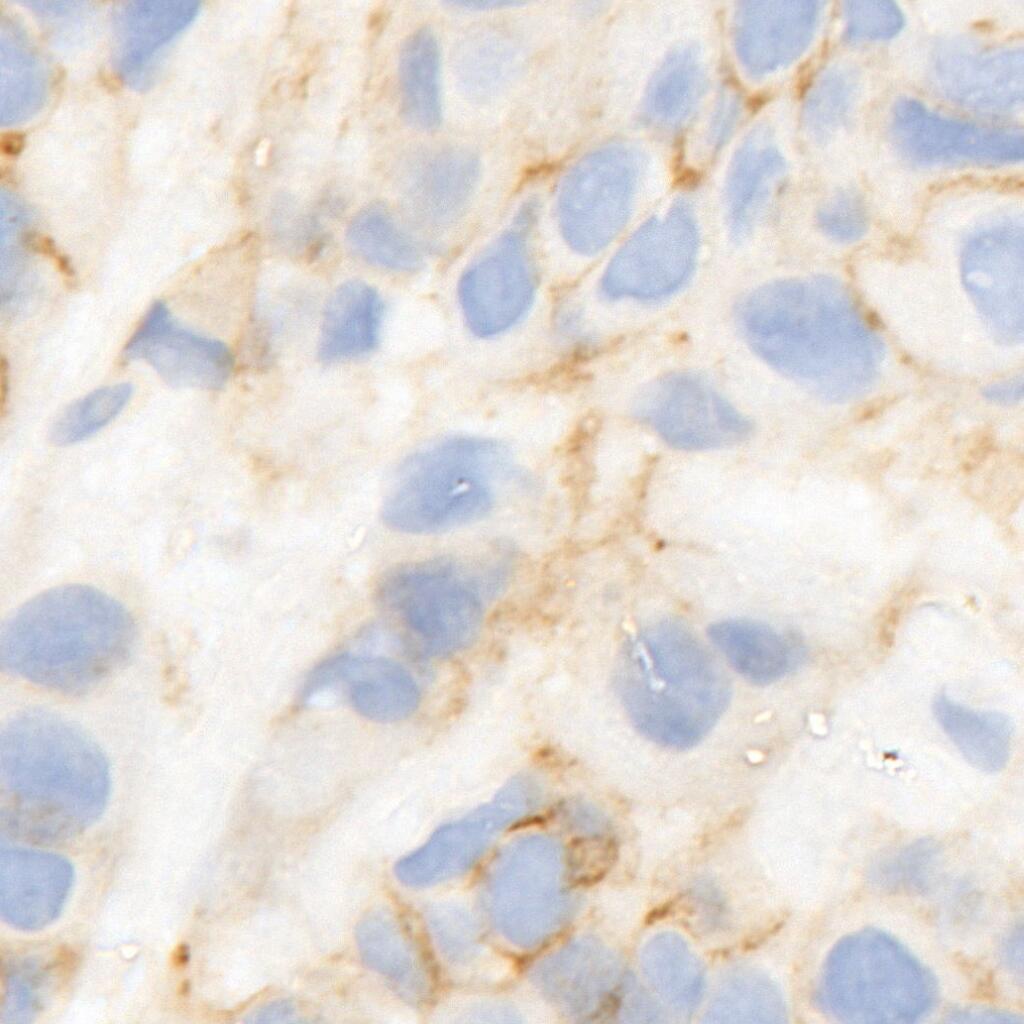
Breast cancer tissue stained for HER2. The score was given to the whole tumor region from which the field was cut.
Region's HER2 IHC score: 1+ (negative).